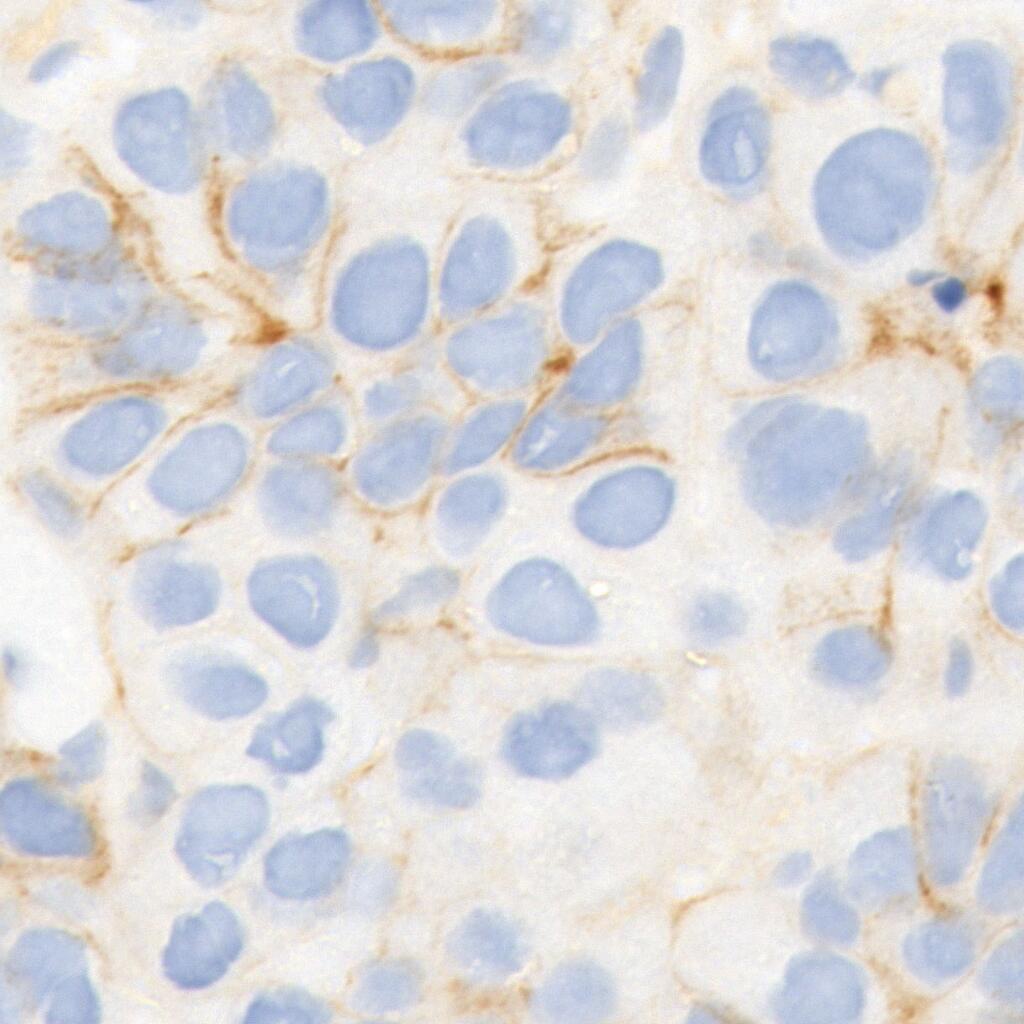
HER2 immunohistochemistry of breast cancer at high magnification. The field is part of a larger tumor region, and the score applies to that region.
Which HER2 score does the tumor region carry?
The region scores 1+, a score defined as faint or weak, incomplete membrane staining. The result is negative.